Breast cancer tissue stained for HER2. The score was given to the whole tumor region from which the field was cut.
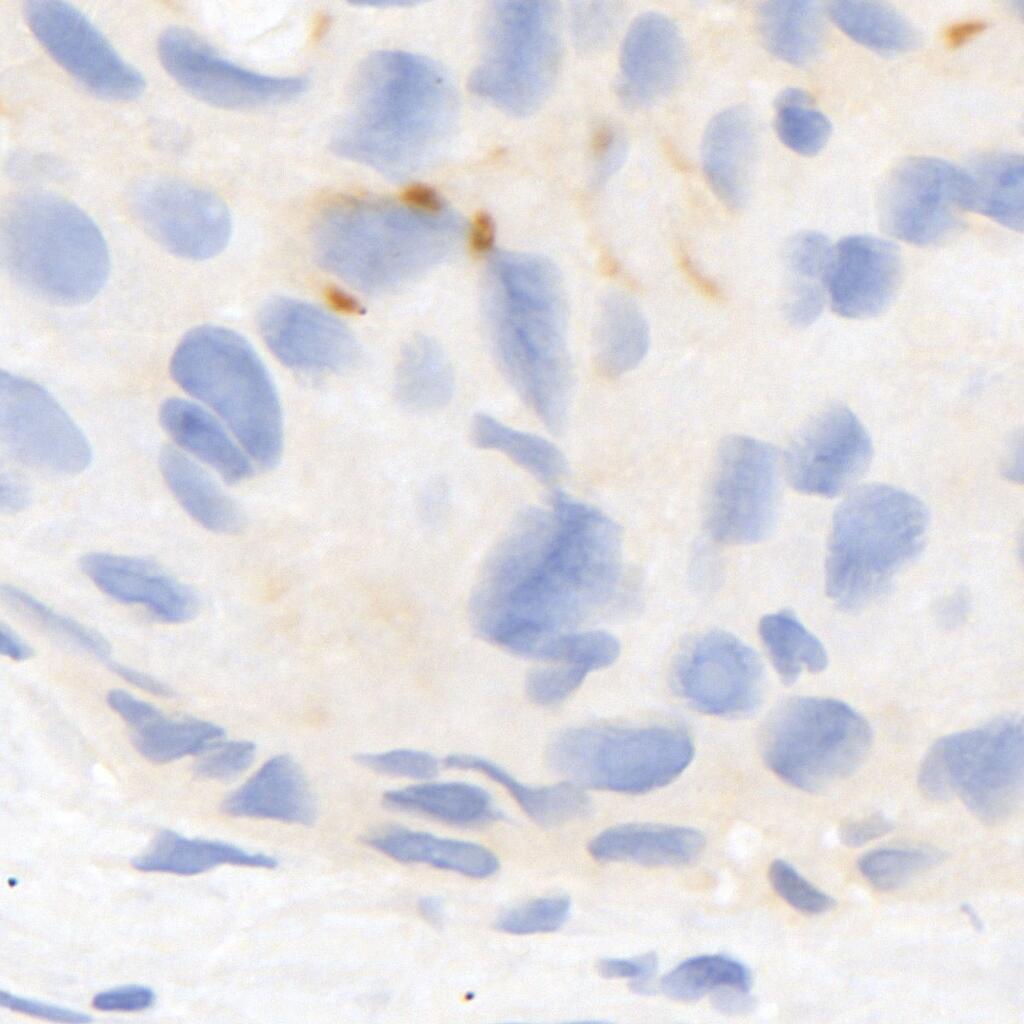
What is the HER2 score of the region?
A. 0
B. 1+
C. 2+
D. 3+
A. 0